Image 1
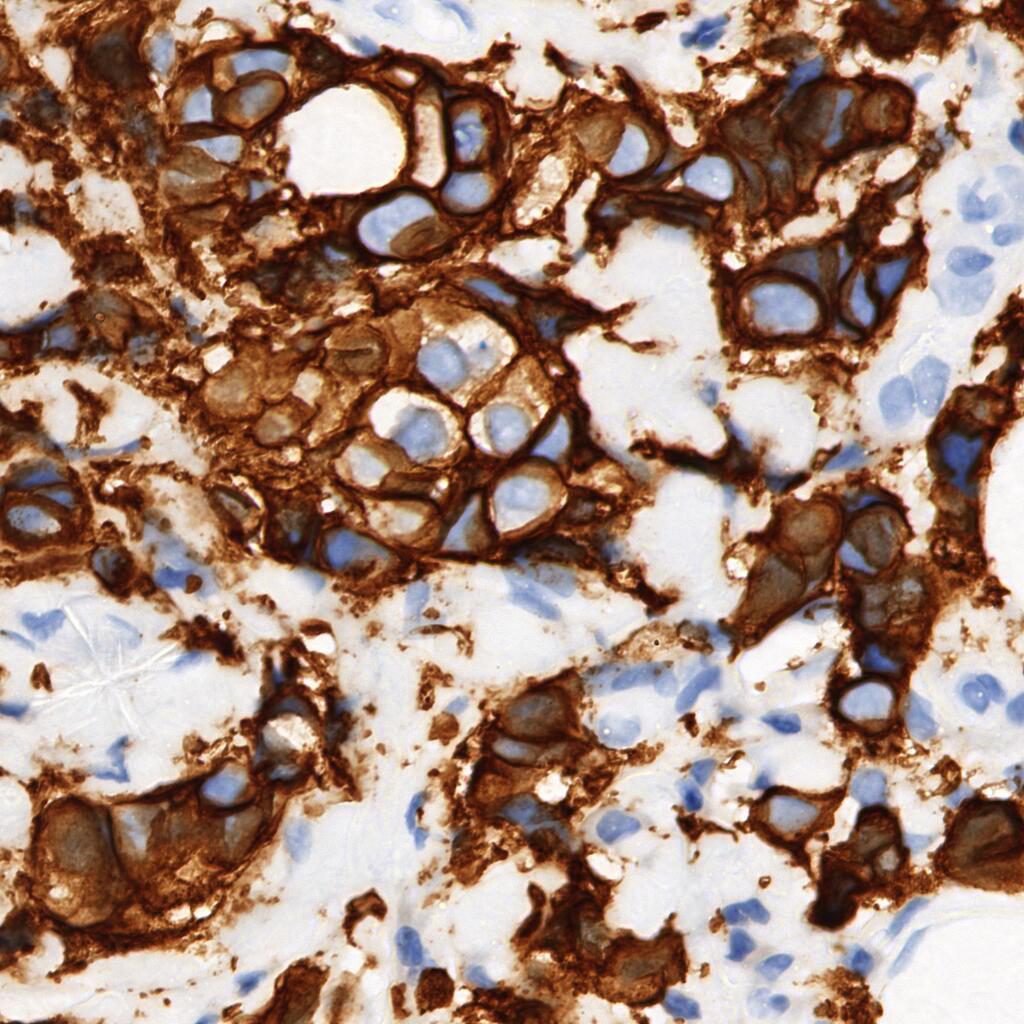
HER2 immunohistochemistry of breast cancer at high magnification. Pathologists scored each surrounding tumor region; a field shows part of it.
IHC score of the tumor region: 3+
Interpretation: positive
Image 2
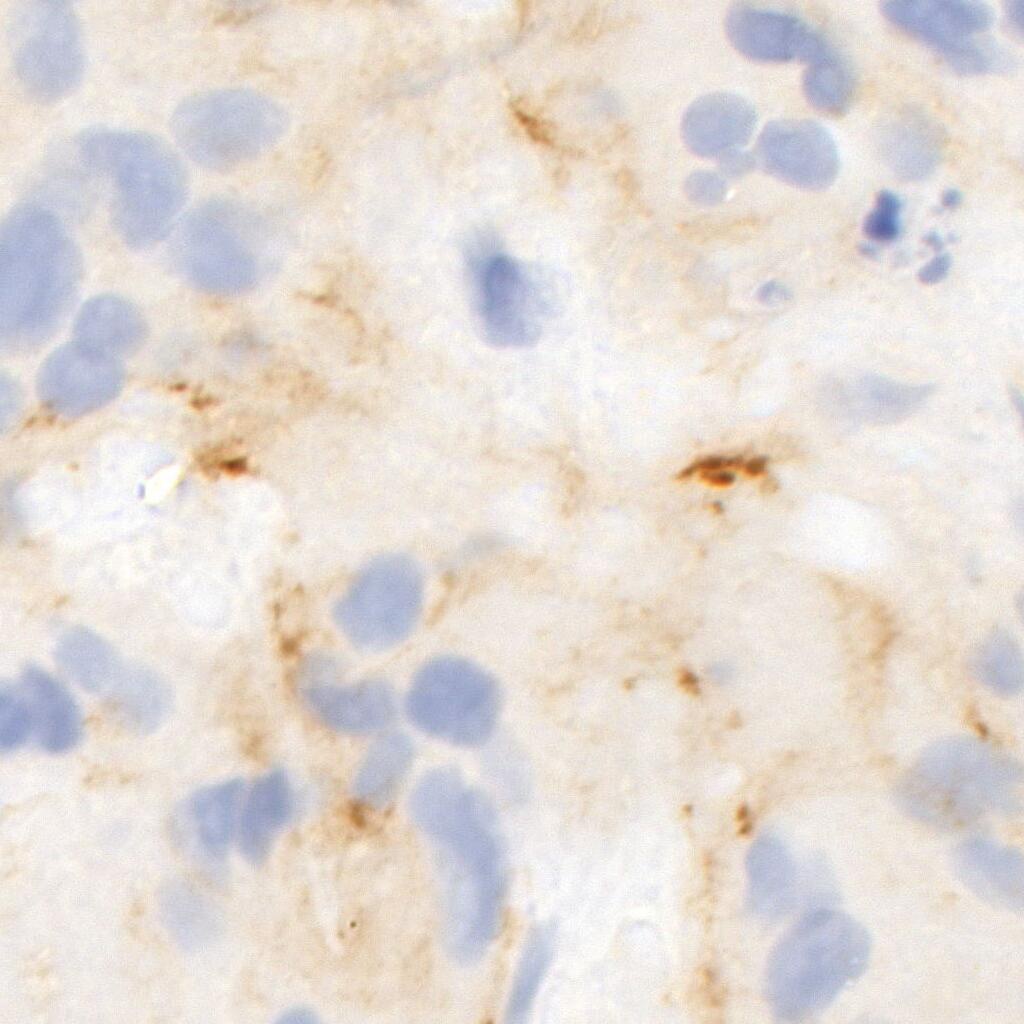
IHC score of the tumor region: 1+
Interpretation: negative
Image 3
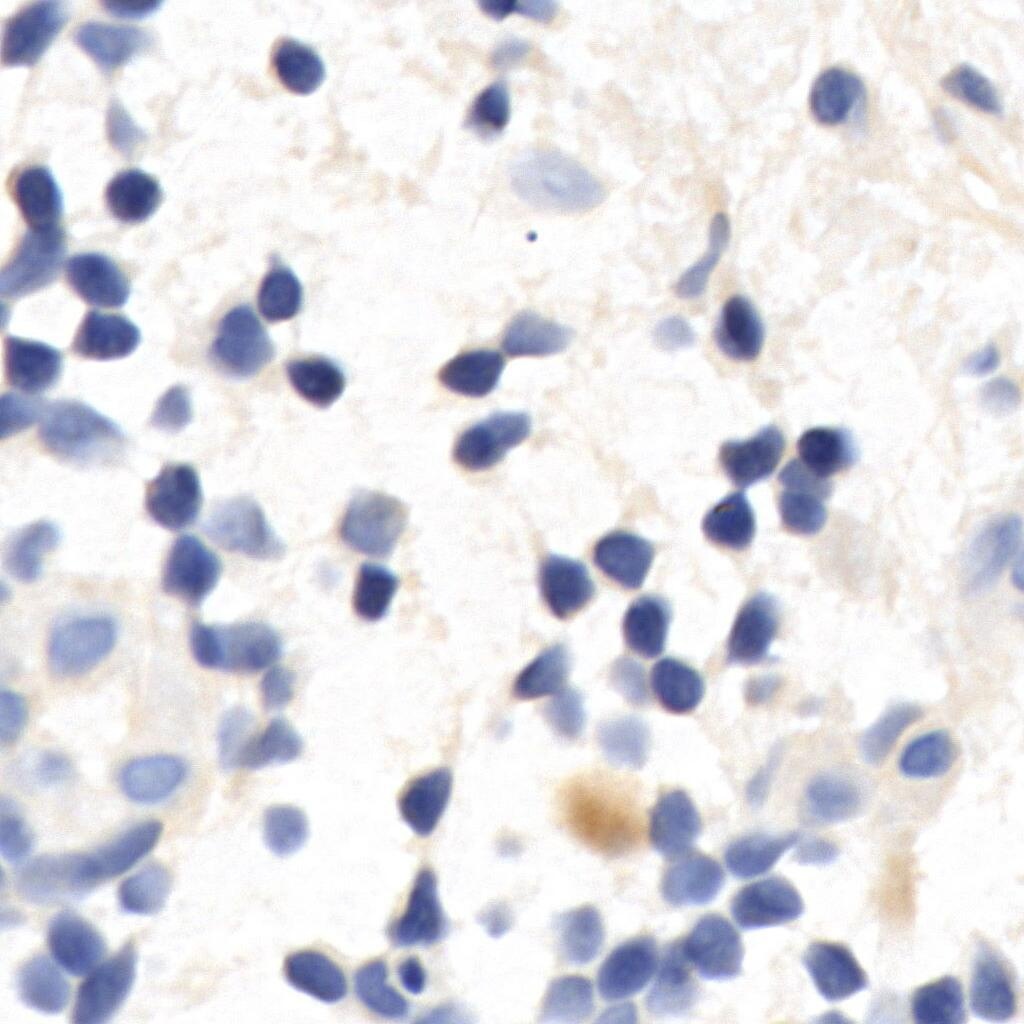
Region's HER2 IHC score: 0
Interpretation: negative